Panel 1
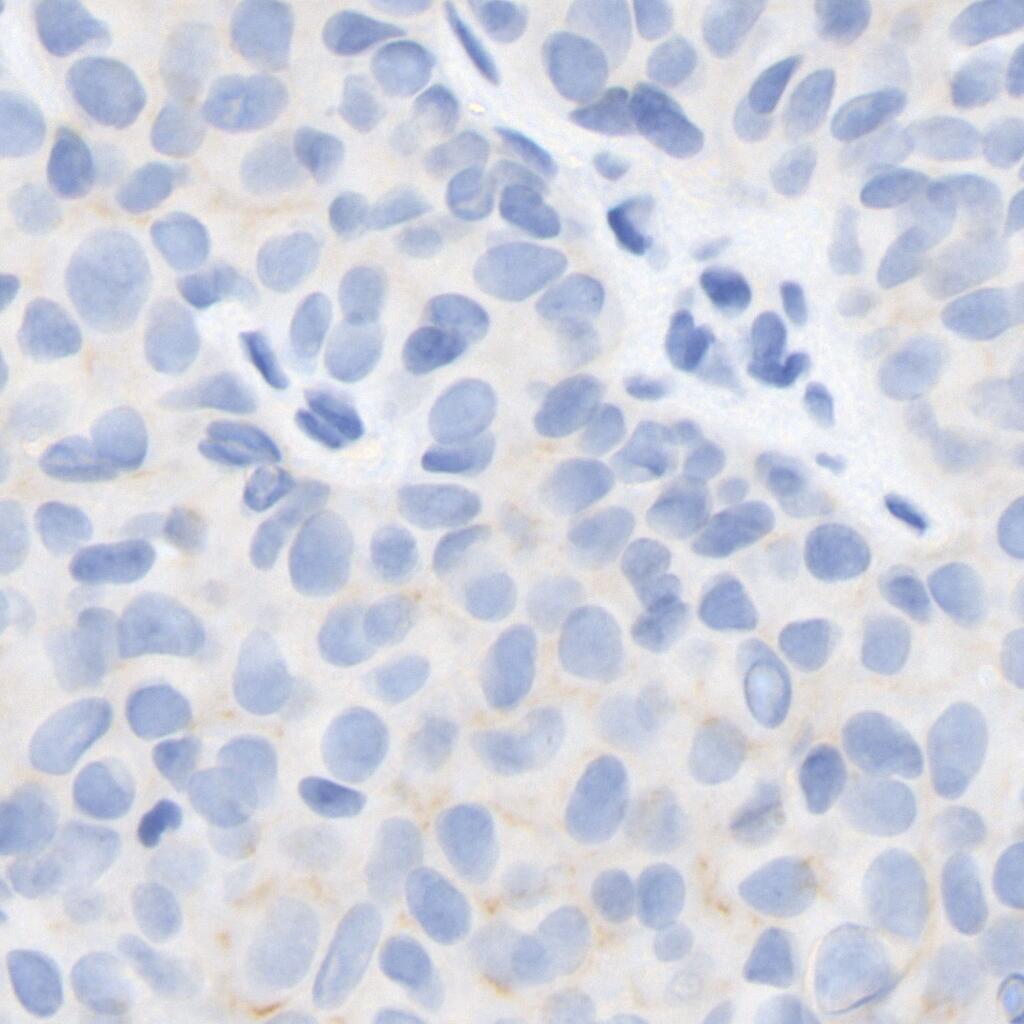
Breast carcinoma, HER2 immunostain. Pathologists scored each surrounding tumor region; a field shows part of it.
The region is negative for HER2 by immunohistochemistry (score 0).
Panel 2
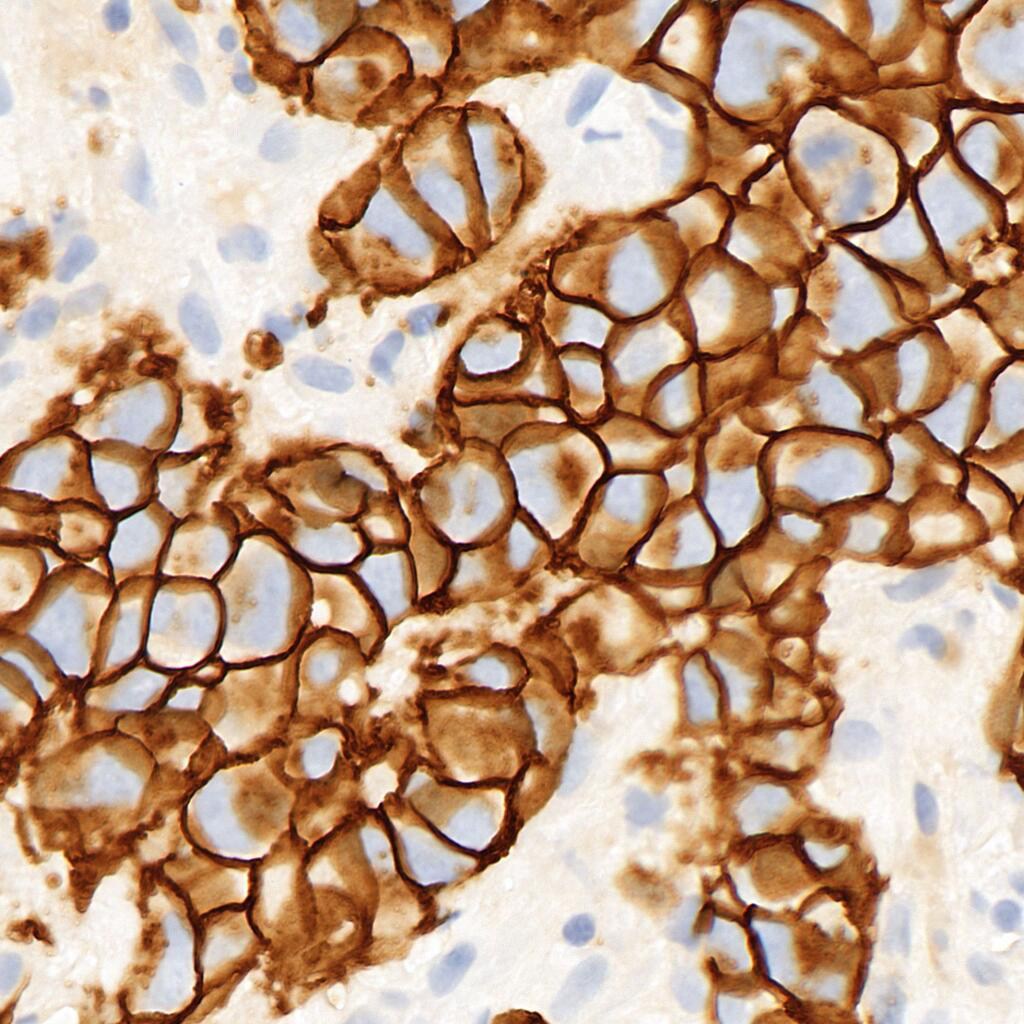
HER2 score of the region: 3+ (positive).